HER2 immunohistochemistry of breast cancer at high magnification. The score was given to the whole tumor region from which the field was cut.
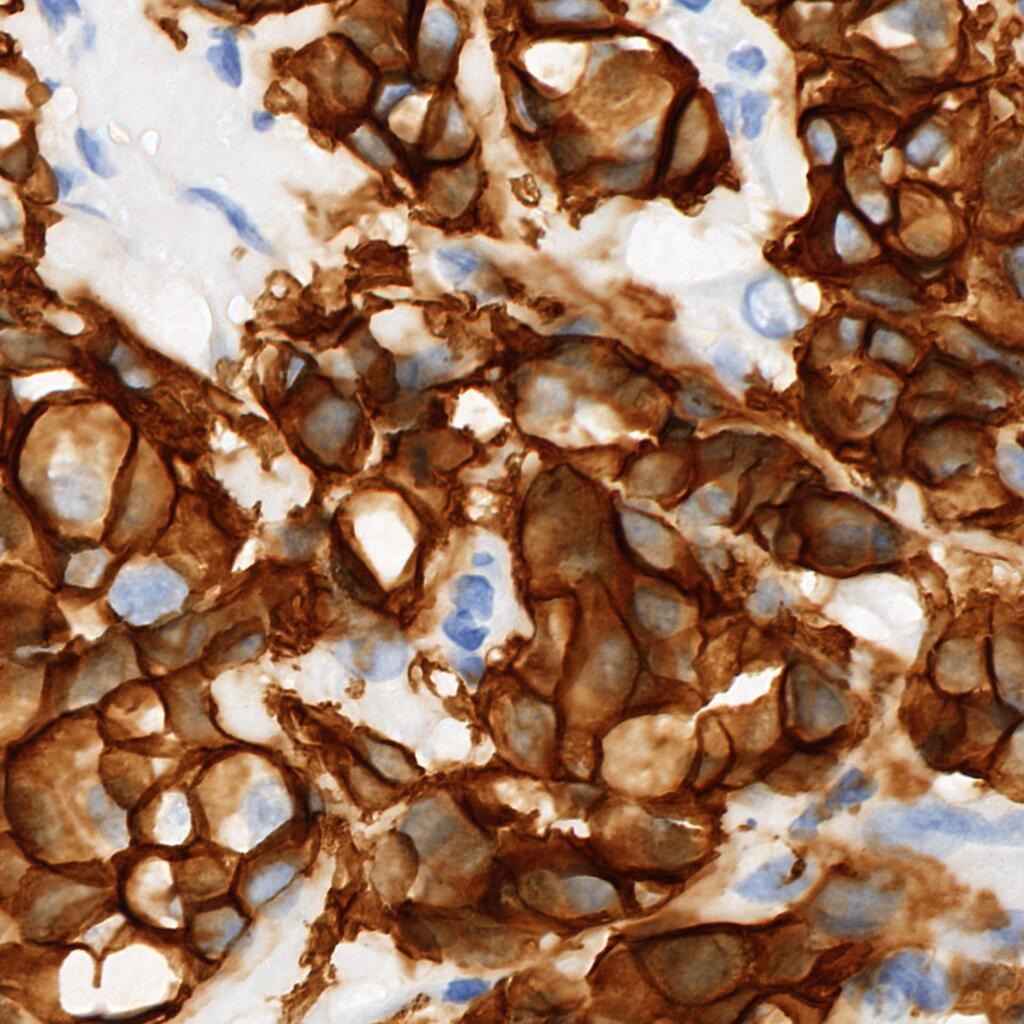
{"region_her2_ihc_score": "3+", "interpretation": "positive"}